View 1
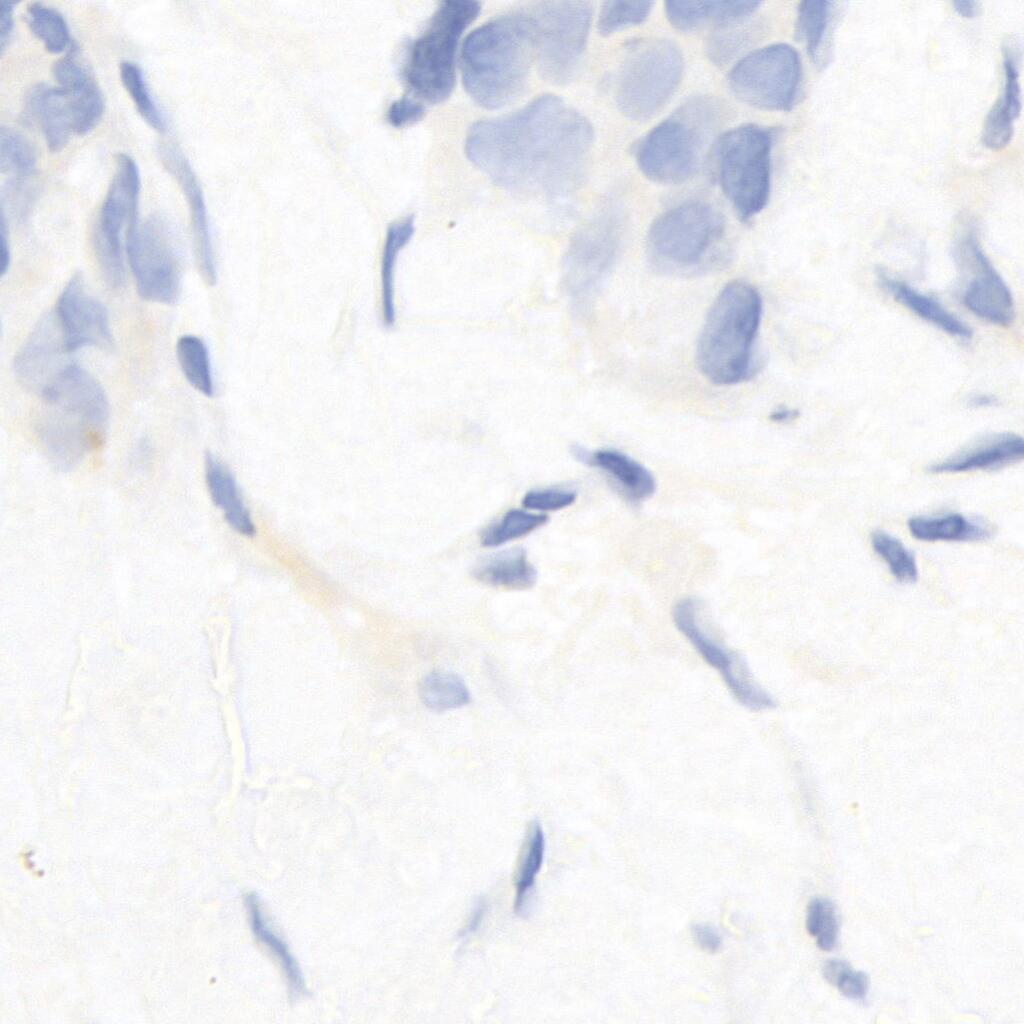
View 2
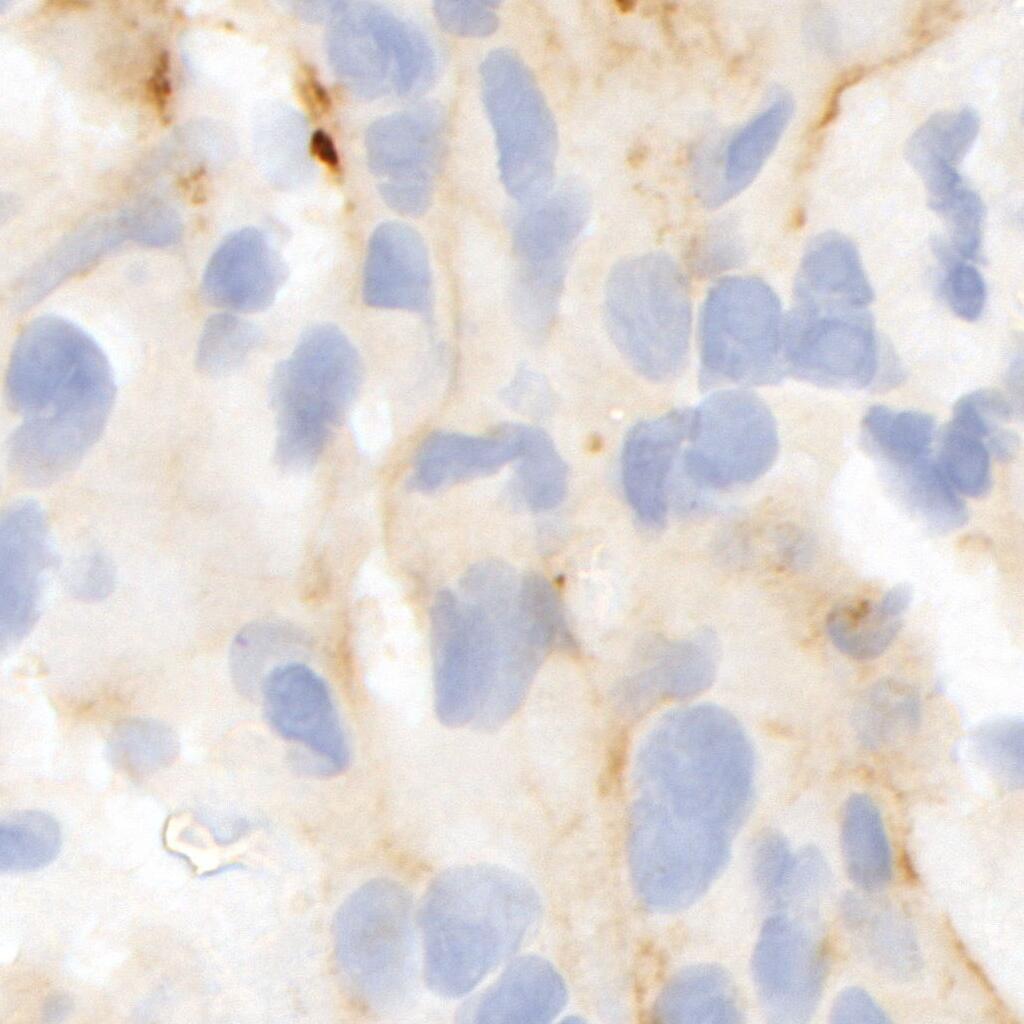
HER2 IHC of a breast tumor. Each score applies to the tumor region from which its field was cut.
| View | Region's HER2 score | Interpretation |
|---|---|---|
| 1 | 0 | negative |
| 2 | 1+ | negative |